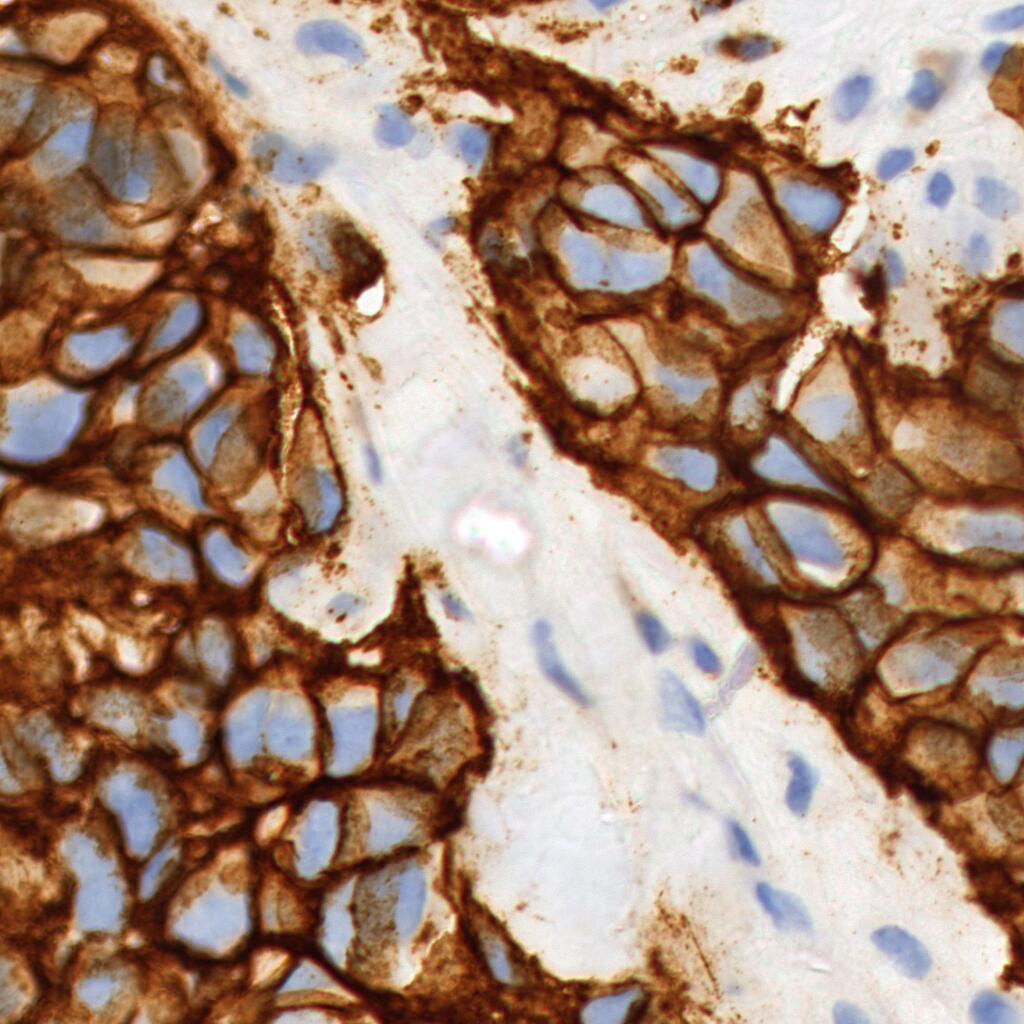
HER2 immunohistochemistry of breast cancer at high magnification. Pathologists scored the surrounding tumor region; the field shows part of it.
IHC score of the tumor region: 3+
Interpretation: positive